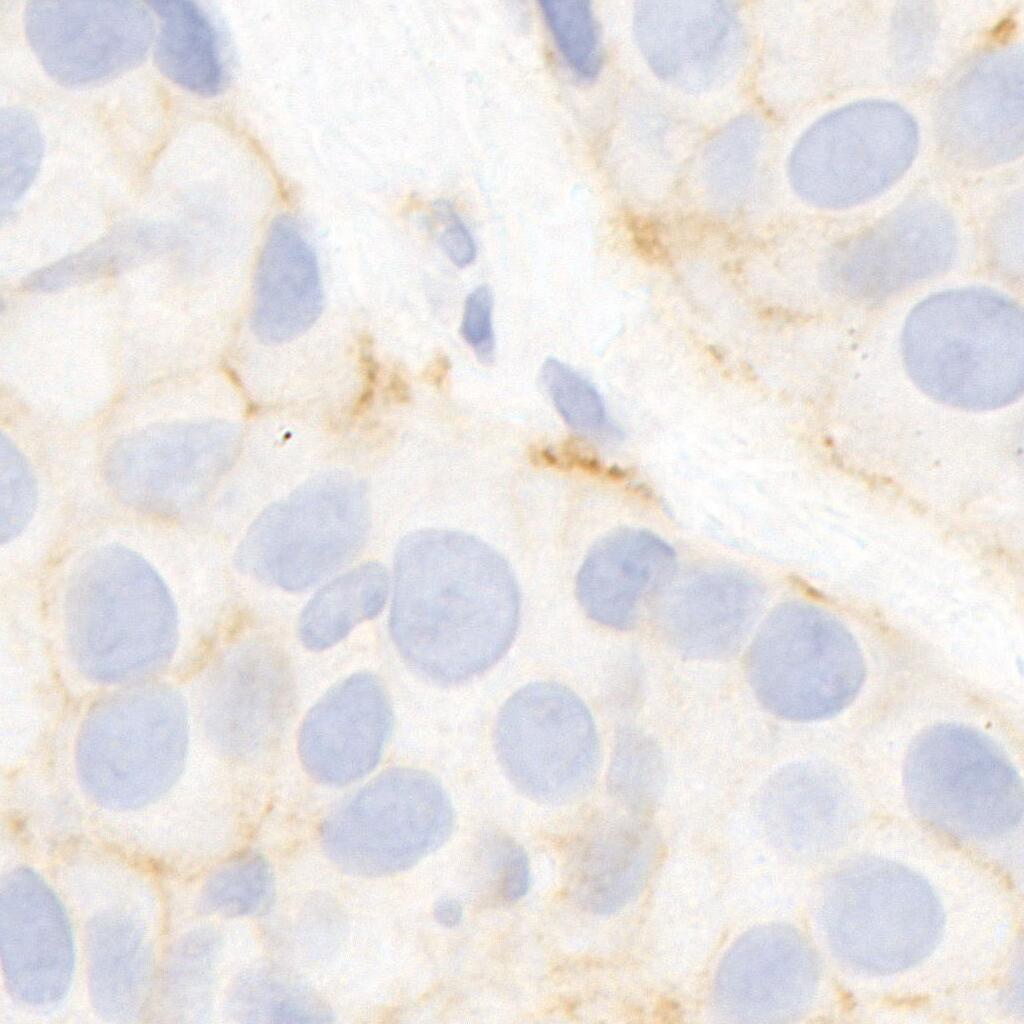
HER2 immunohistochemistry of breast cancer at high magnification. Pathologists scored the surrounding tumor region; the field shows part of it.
Region's HER2 IHC score: 1+
Interpretation: negative